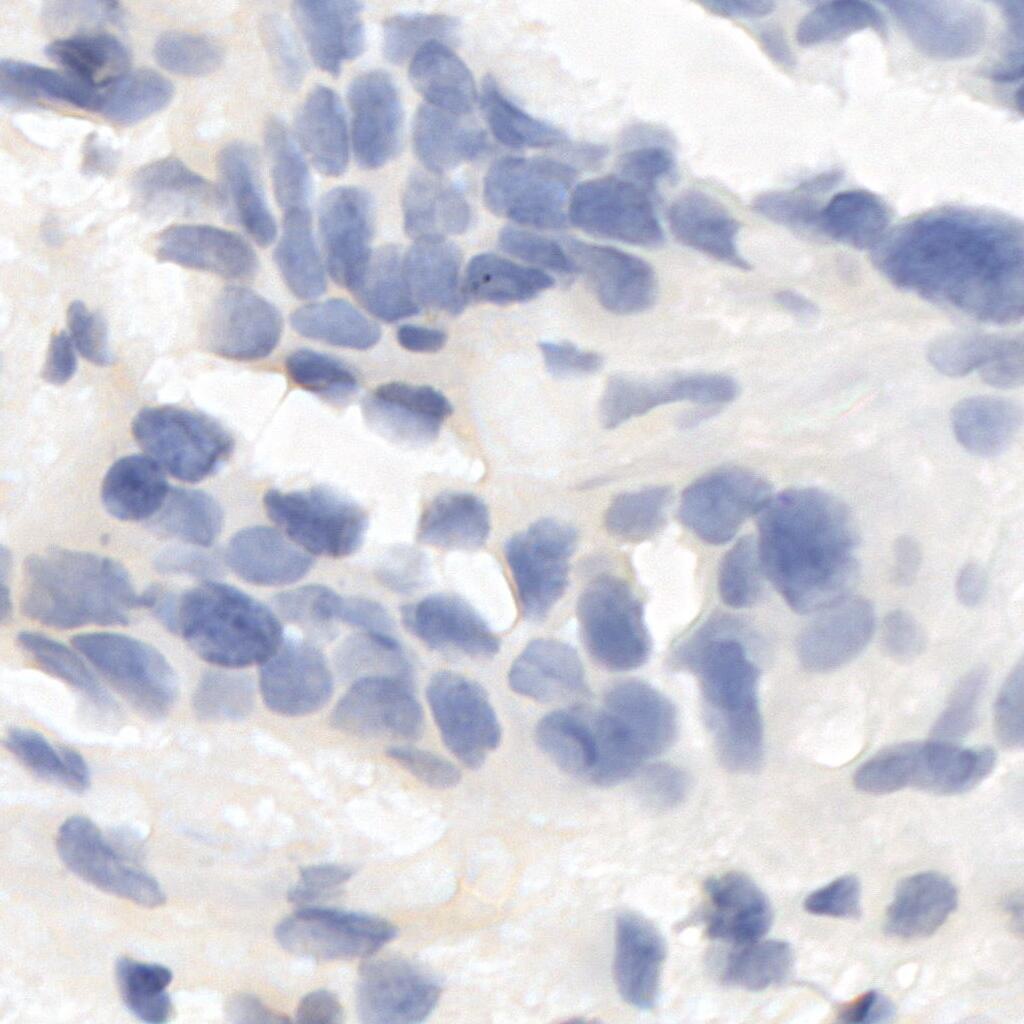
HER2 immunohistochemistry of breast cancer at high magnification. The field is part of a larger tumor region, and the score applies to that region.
HER2 score of the region: 0
Interpretation: negative